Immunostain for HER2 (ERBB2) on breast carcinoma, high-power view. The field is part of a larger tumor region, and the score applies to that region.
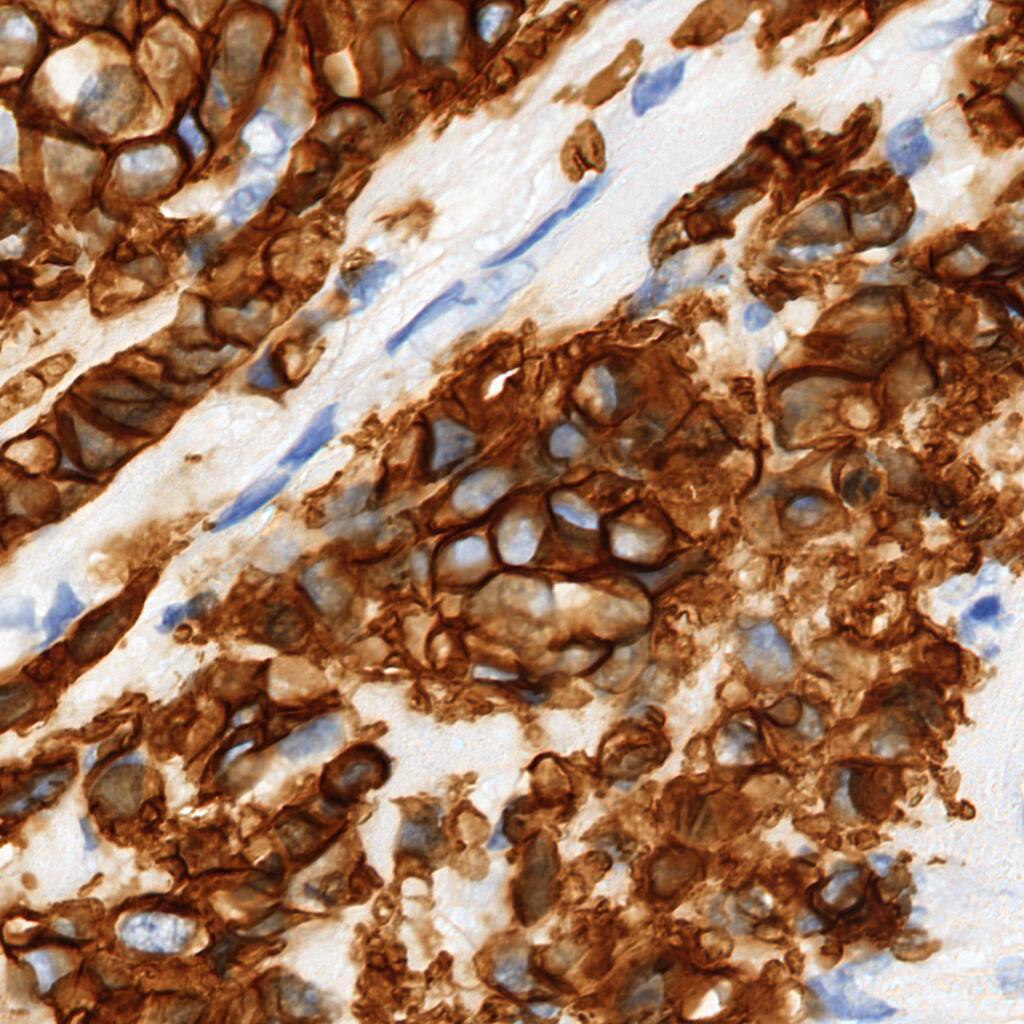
IHC score of the tumor region: 3+ (positive).